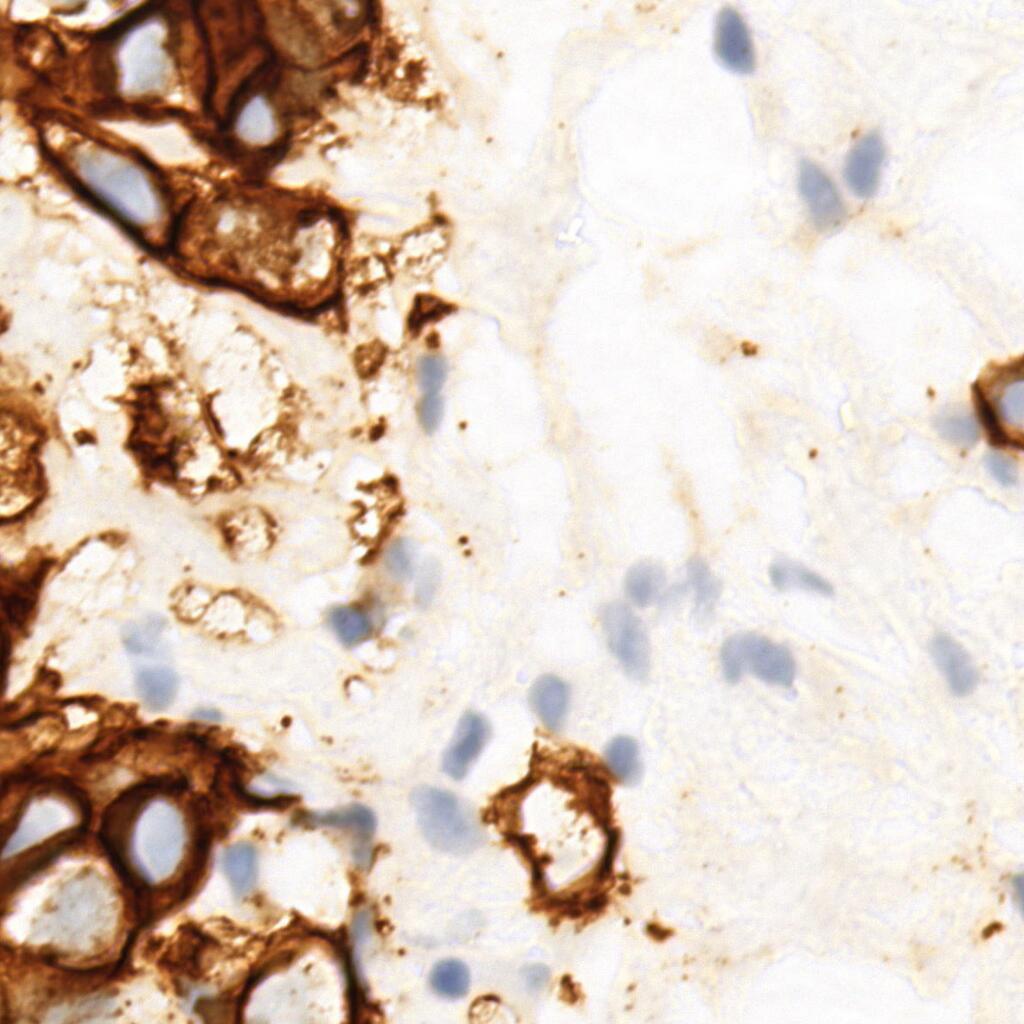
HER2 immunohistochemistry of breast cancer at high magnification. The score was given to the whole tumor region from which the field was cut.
IHC score of the tumor region: 3+
Interpretation: positive